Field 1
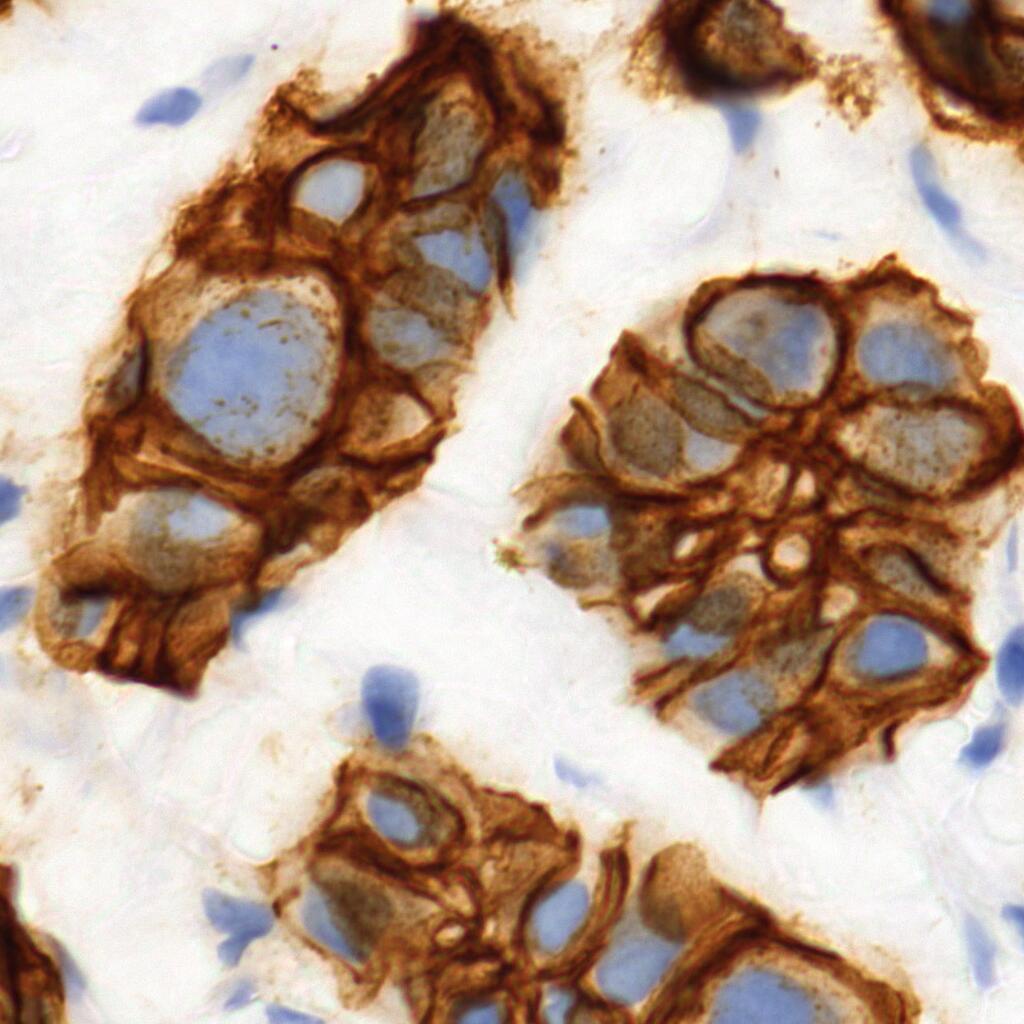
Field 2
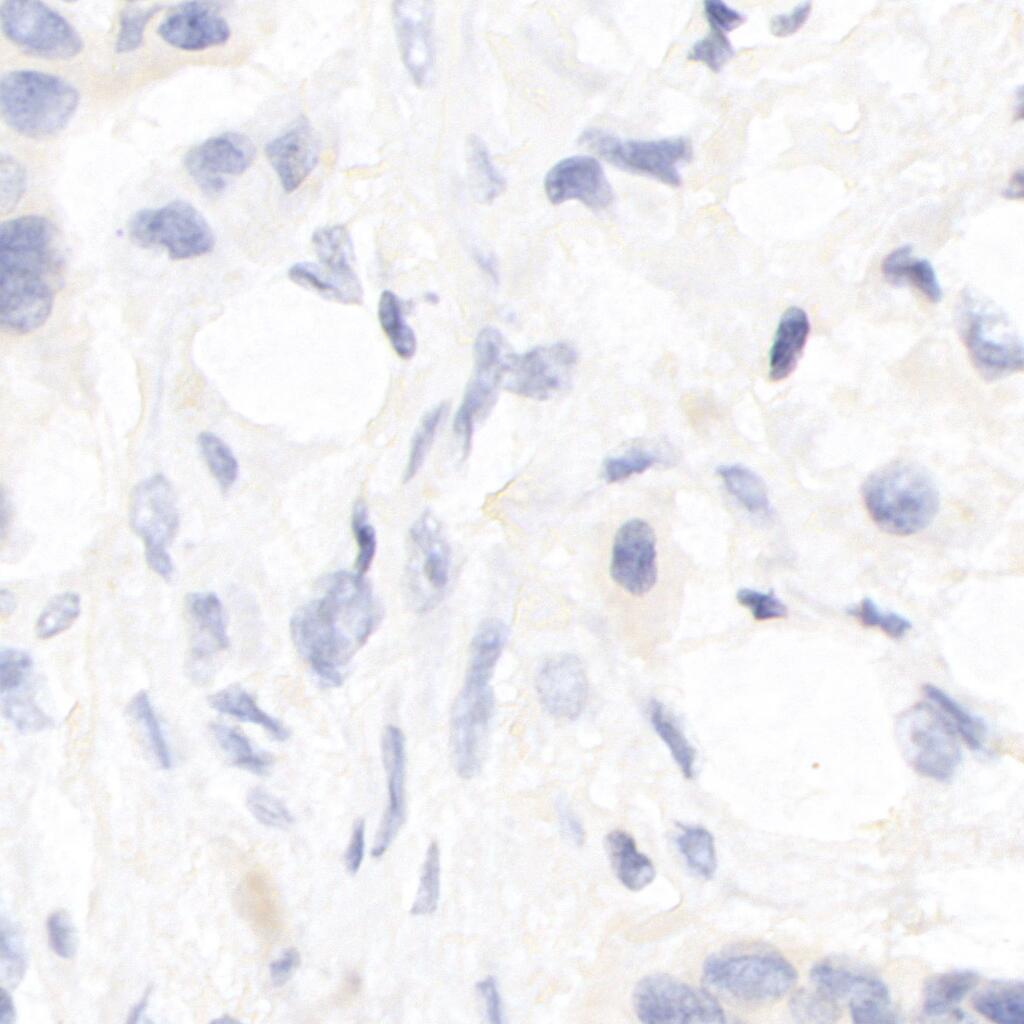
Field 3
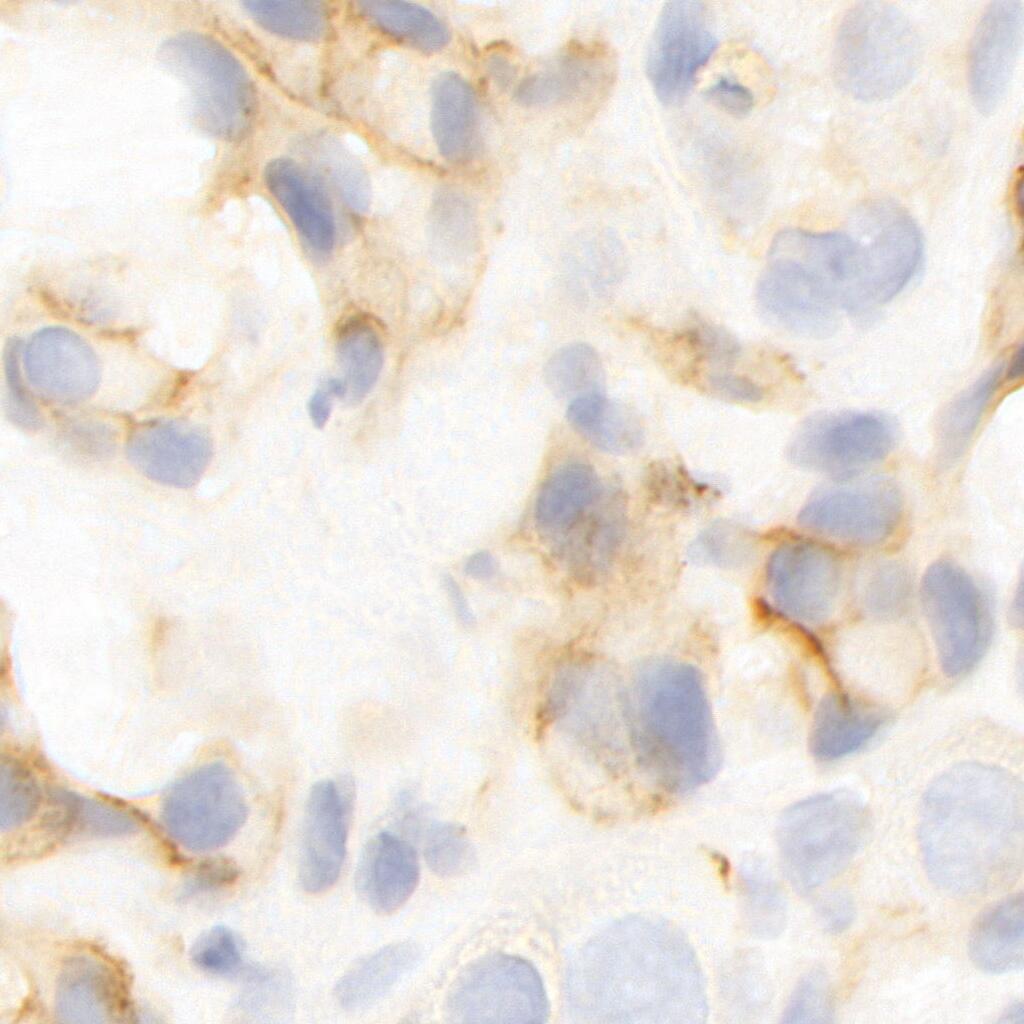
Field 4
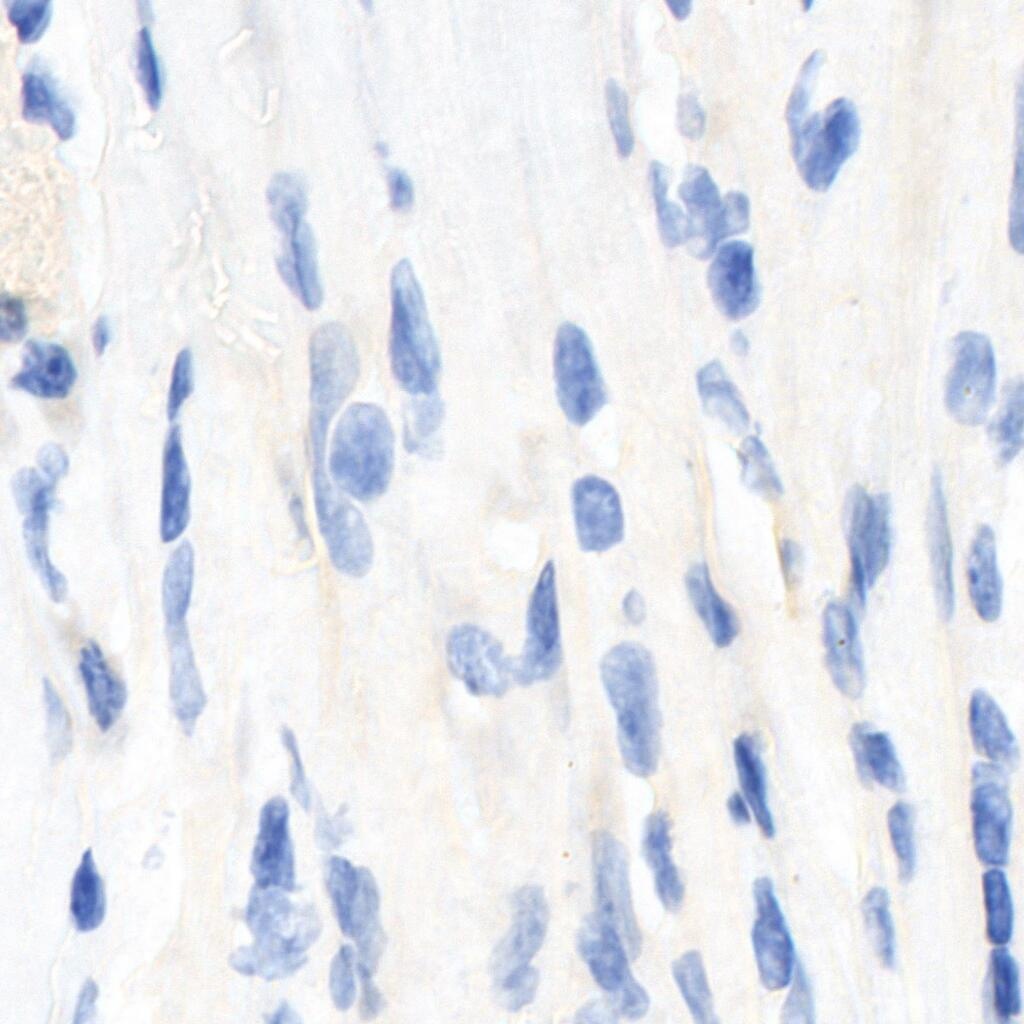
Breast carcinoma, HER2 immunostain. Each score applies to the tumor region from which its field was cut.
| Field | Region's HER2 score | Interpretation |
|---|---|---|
| 1 | 3+ | positive |
| 2 | 0 | negative |
| 3 | 1+ | negative |
| 4 | 0 | negative |